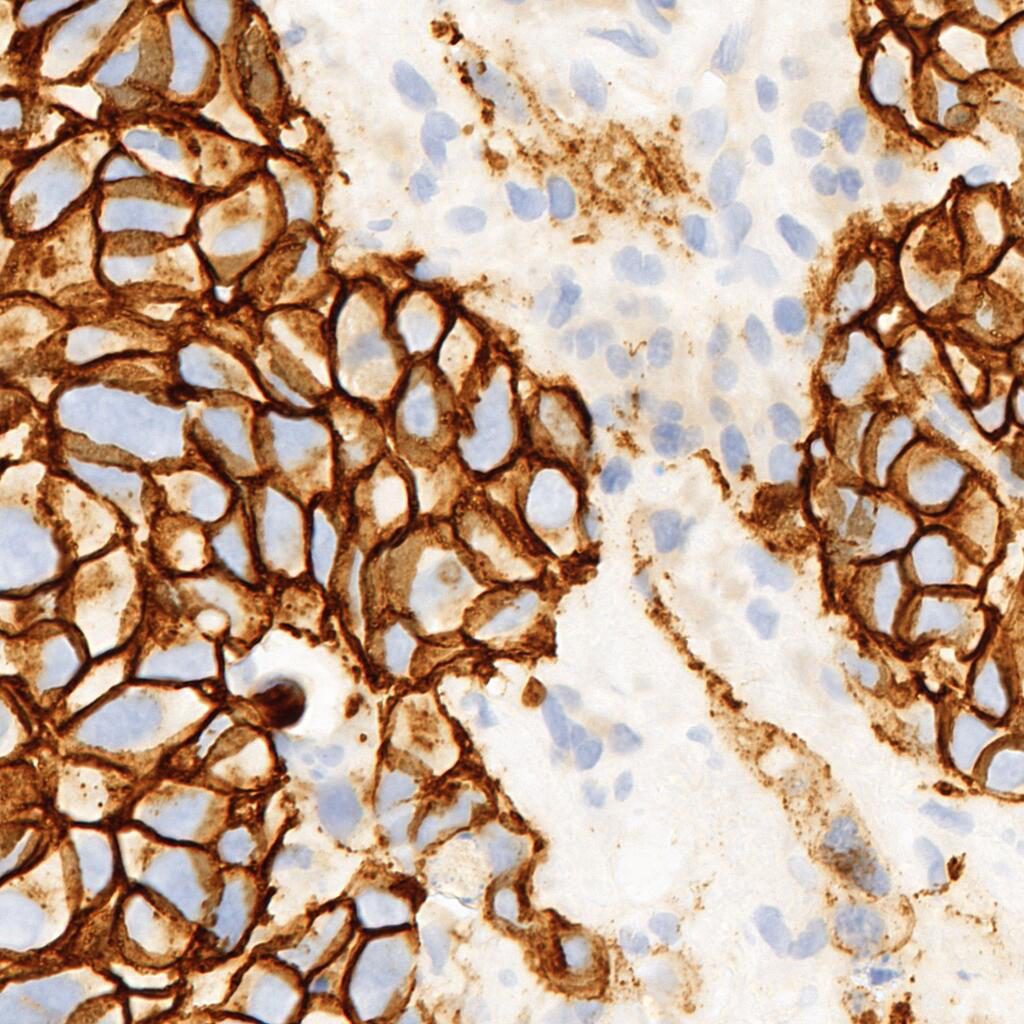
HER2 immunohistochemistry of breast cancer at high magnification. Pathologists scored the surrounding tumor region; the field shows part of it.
{"region_her2_score": "3+", "interpretation": "positive"}